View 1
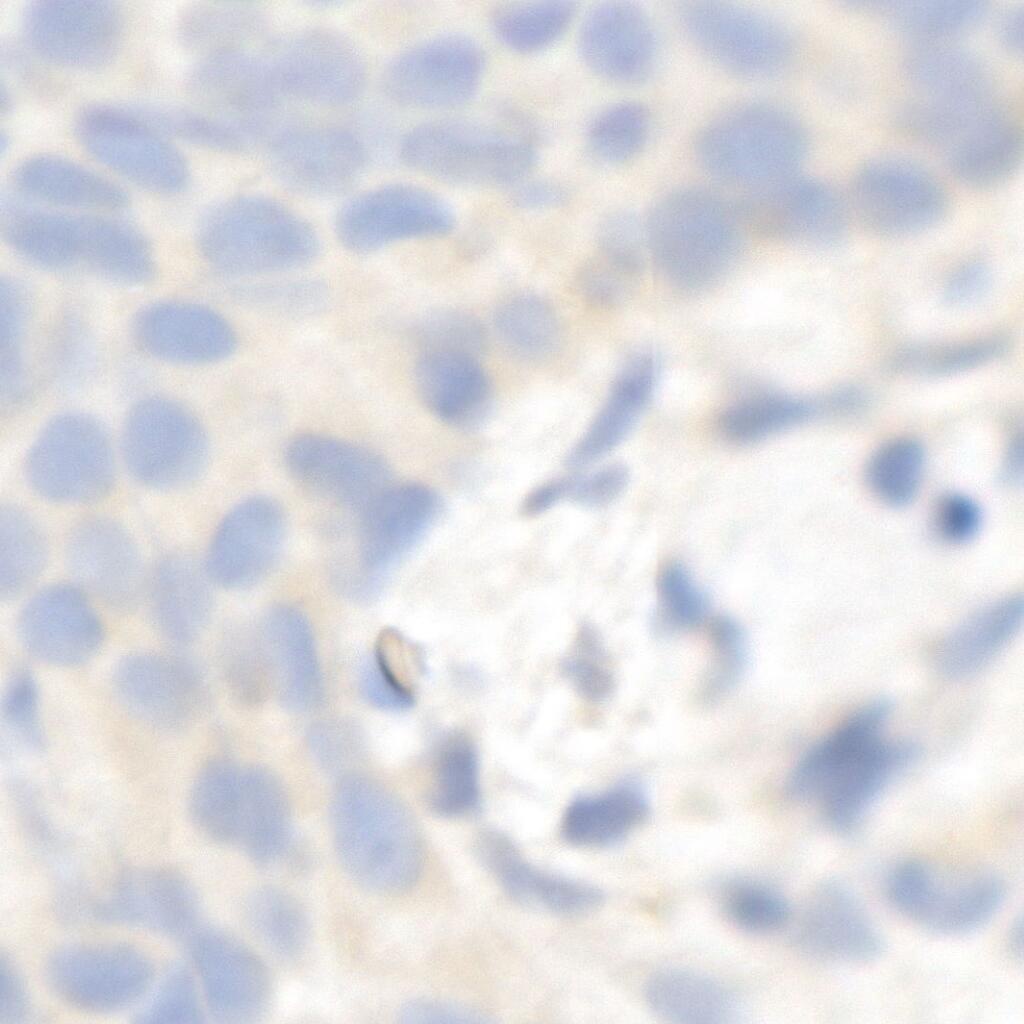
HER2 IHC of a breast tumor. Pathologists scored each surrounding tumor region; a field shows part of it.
The region is negative for HER2 by immunohistochemistry (score 0). One field does not decide a patient's score, which is read over all tumor cells in the specimen.
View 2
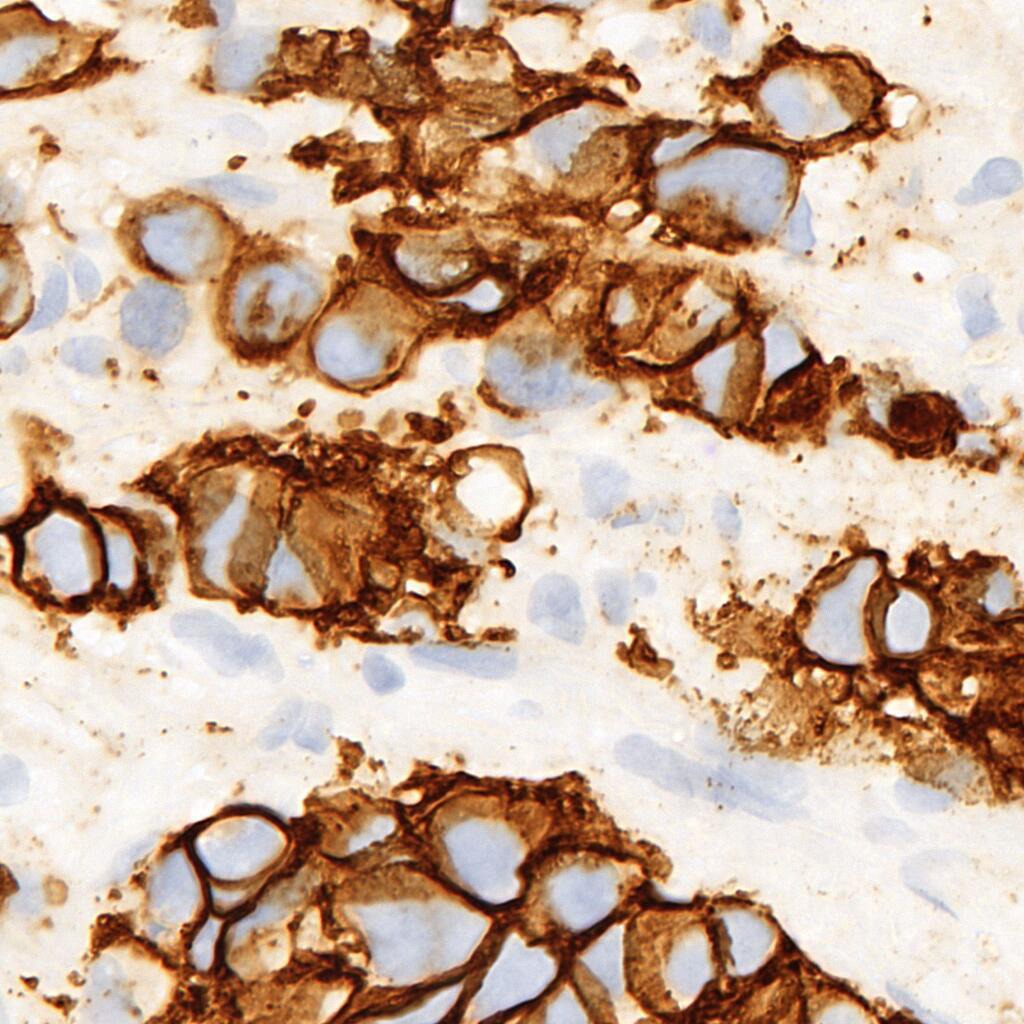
The region scores 3+, which is positive.
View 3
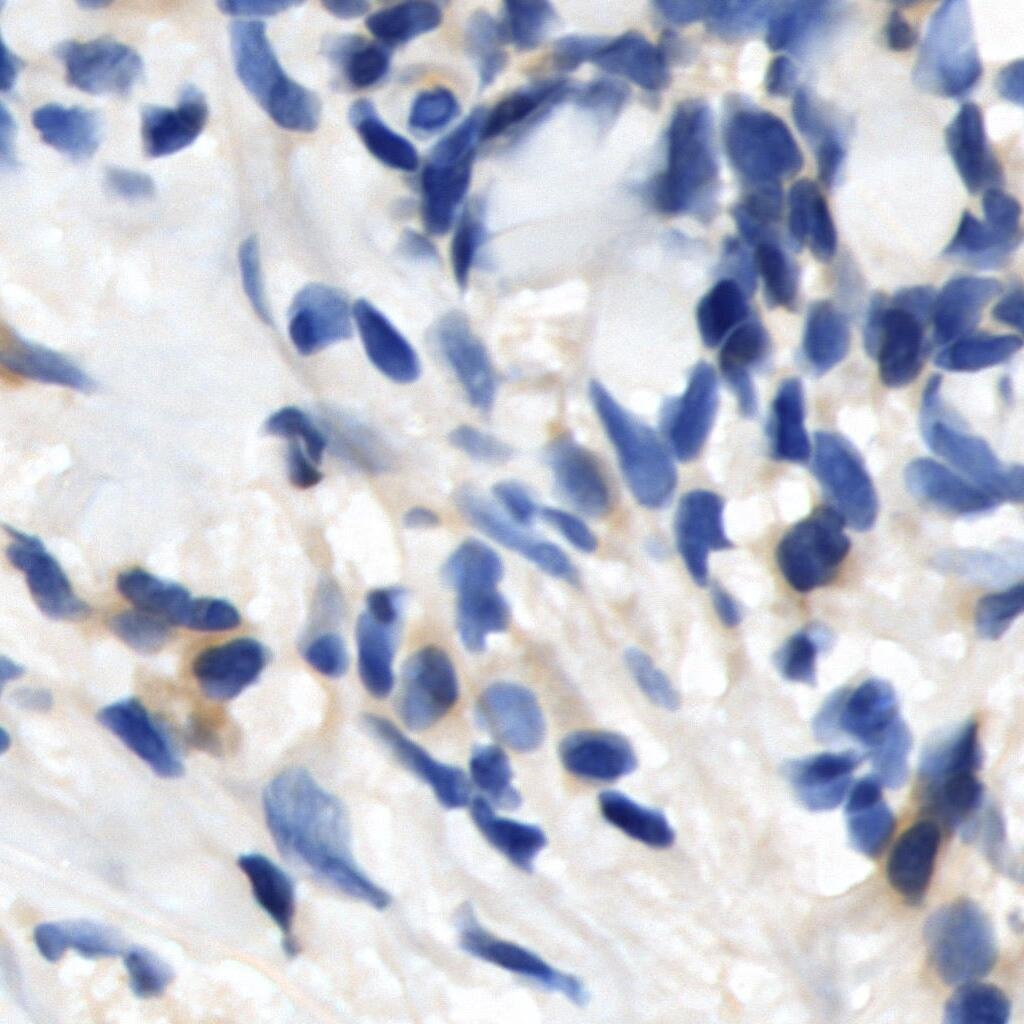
HER2 score of the region: 0 (negative).